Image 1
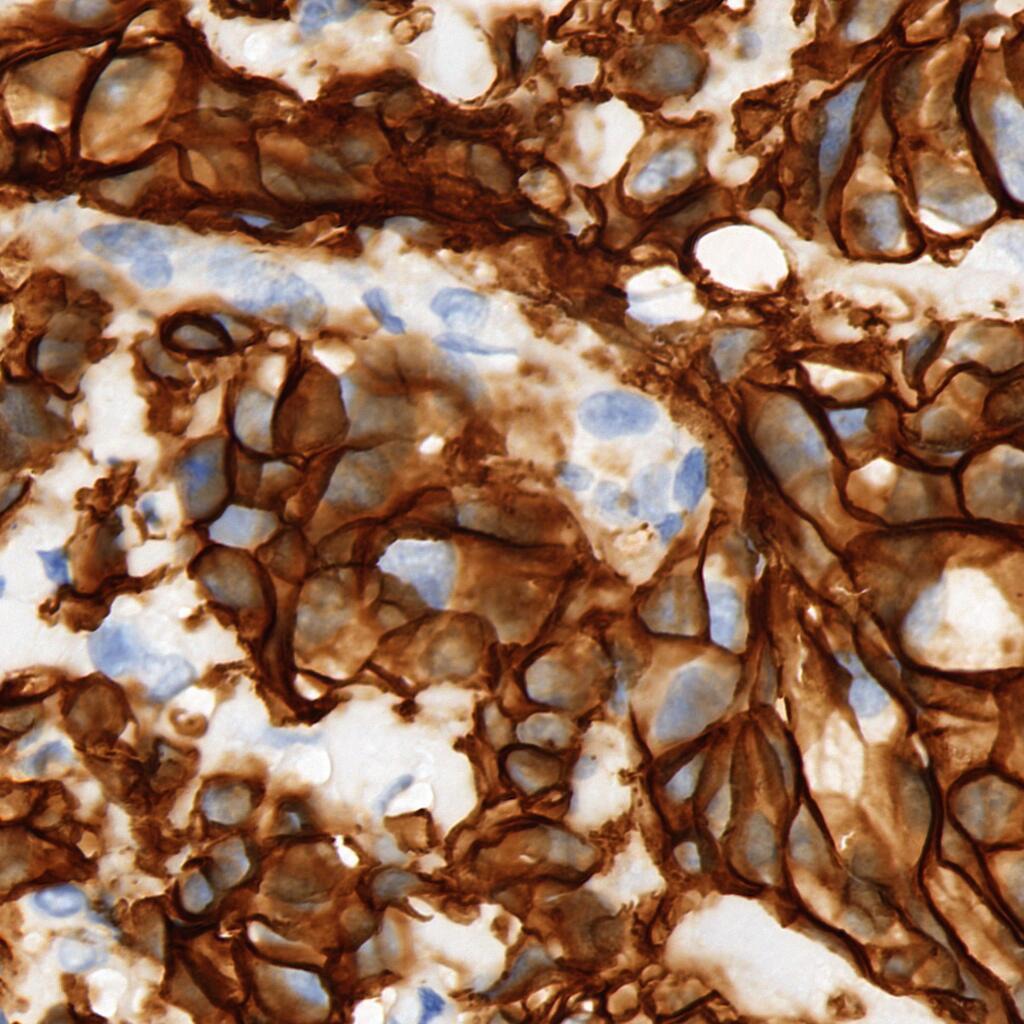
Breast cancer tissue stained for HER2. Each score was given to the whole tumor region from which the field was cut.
HER2 score of the region: 3+, positive. This score means intense, complete circumferential membrane staining in over 10% of tumor cells.
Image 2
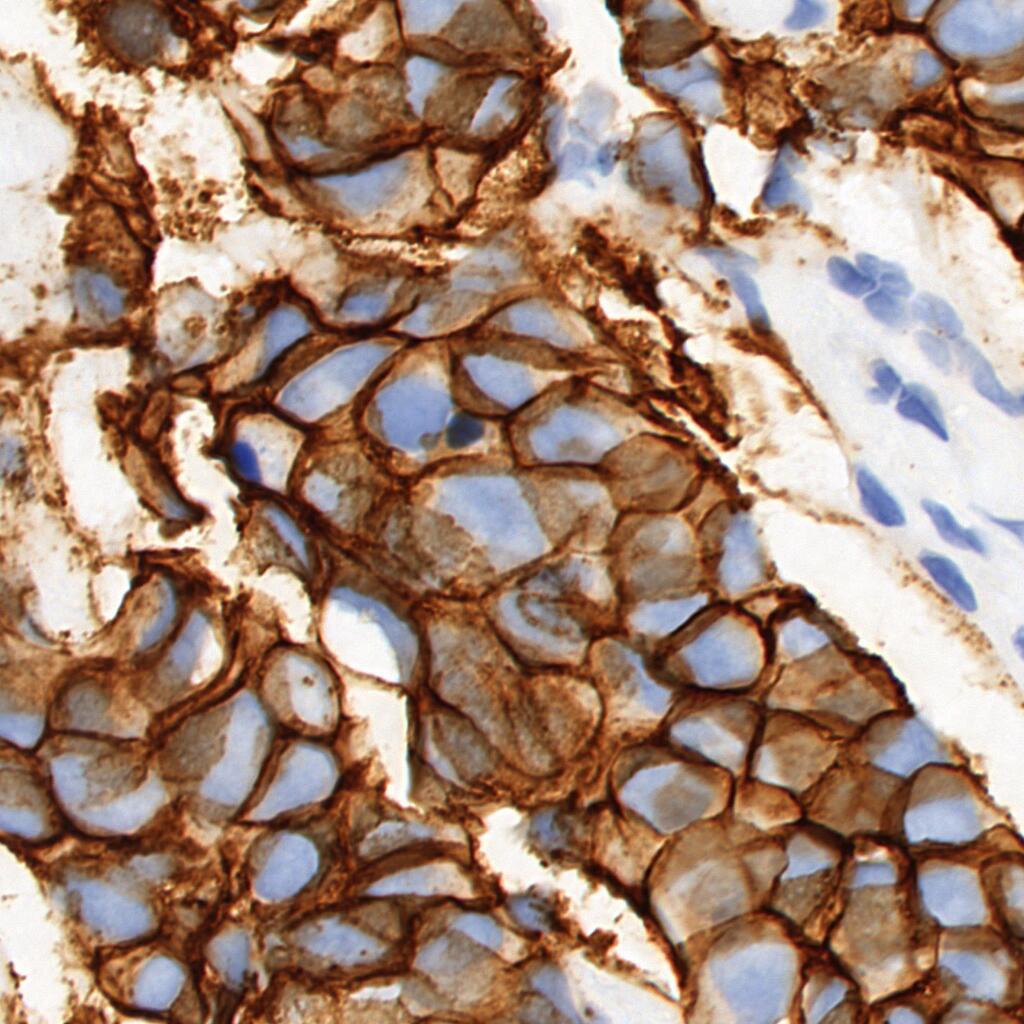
The region scores 3+, a score defined as strong, complete circumferential membrane staining in more than 10% of tumor cells. The result is positive.